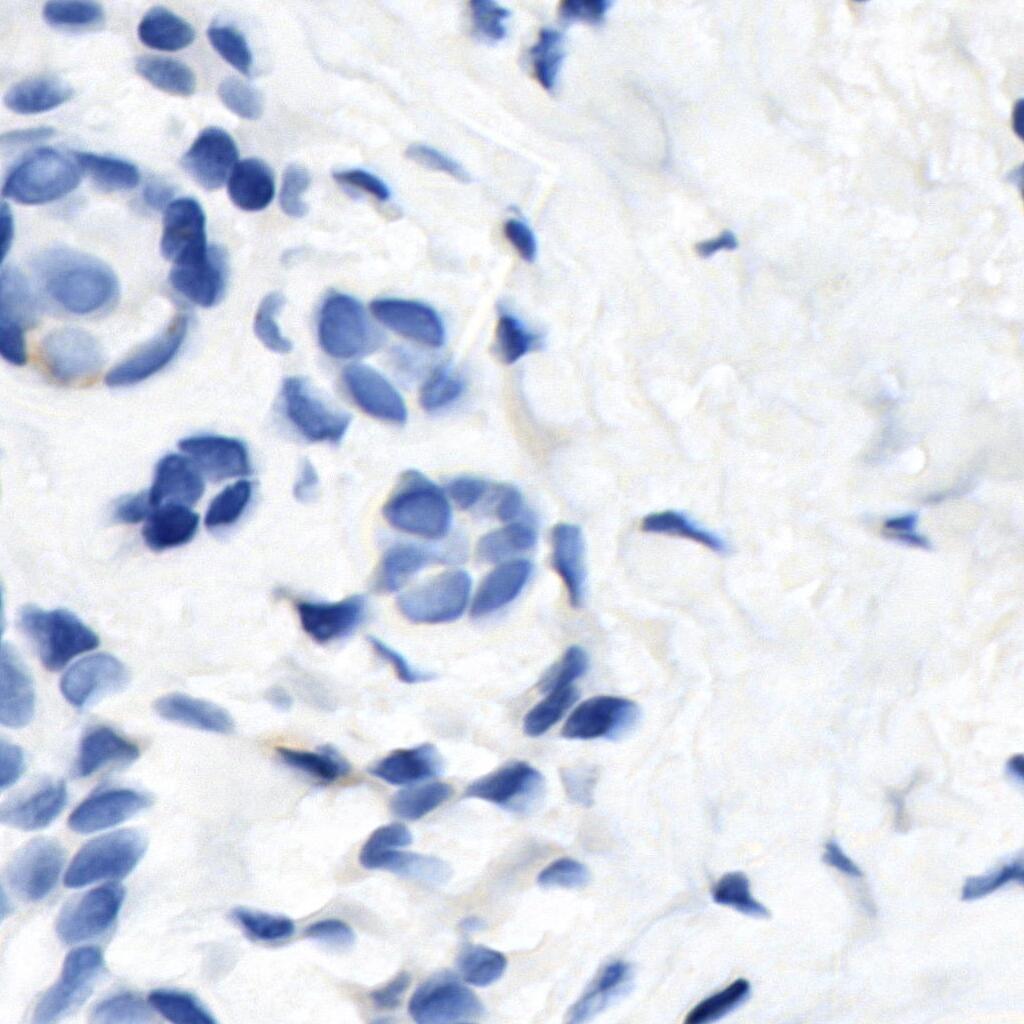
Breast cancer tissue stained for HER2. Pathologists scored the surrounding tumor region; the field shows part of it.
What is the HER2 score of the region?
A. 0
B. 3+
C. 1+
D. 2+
A. 0